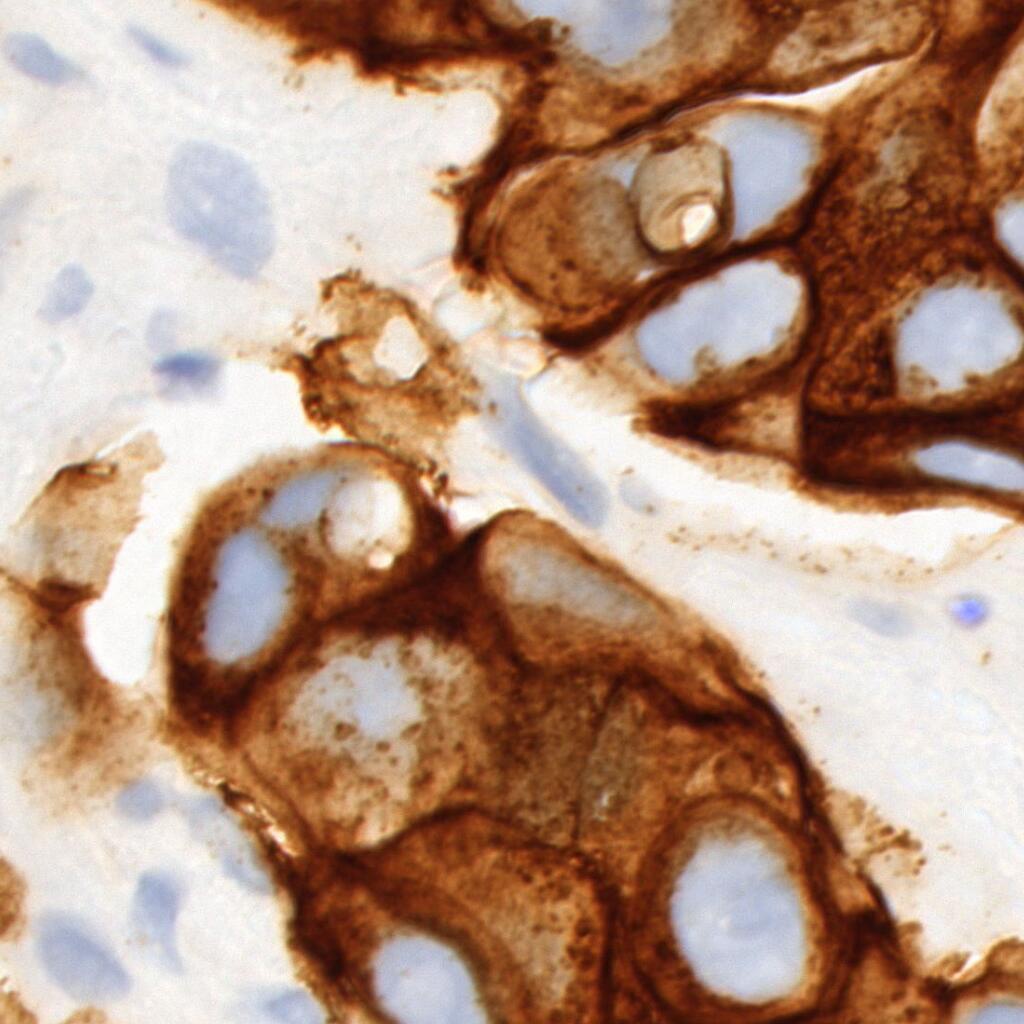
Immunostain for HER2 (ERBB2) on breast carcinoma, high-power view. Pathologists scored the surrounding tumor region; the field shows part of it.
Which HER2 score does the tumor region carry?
IHC score of the tumor region: 3+ (positive).